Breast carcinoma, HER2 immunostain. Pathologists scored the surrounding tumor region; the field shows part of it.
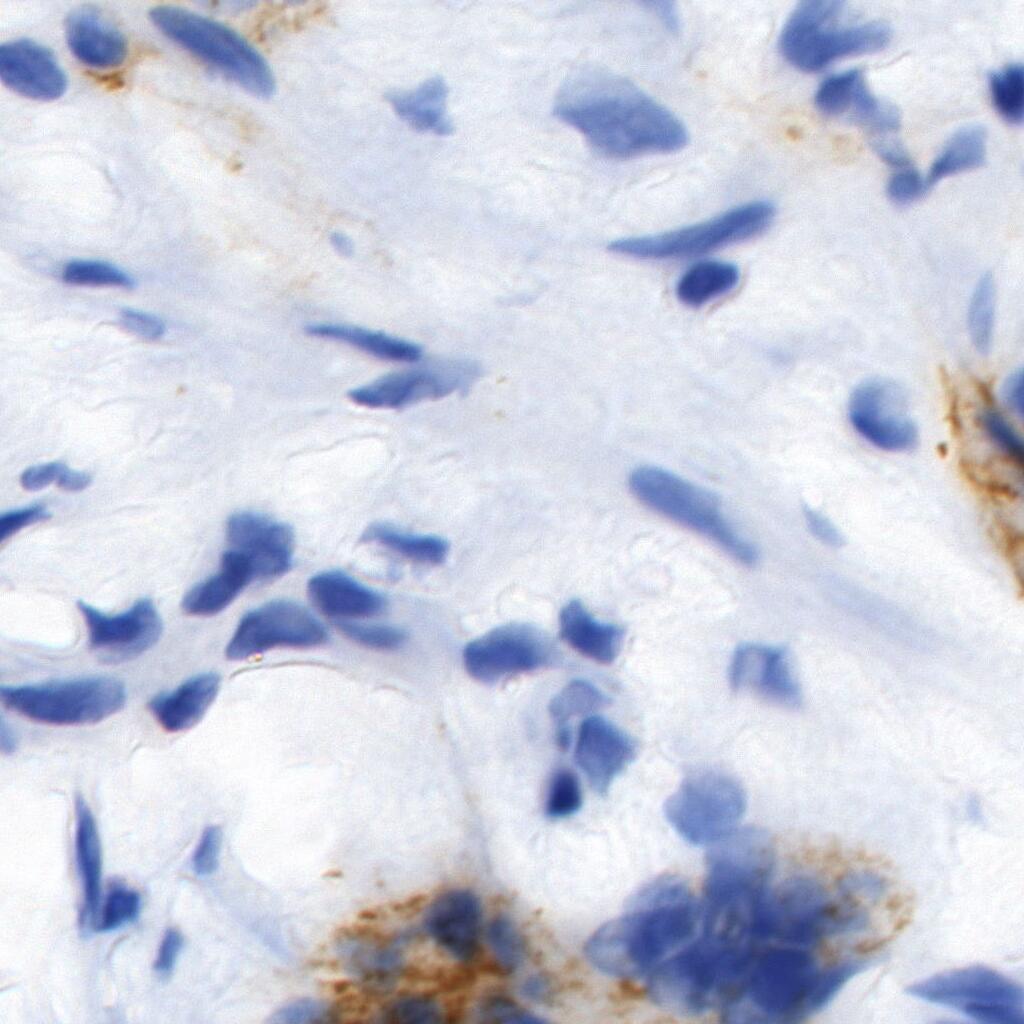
HER2 score of the region: 1+ (negative).